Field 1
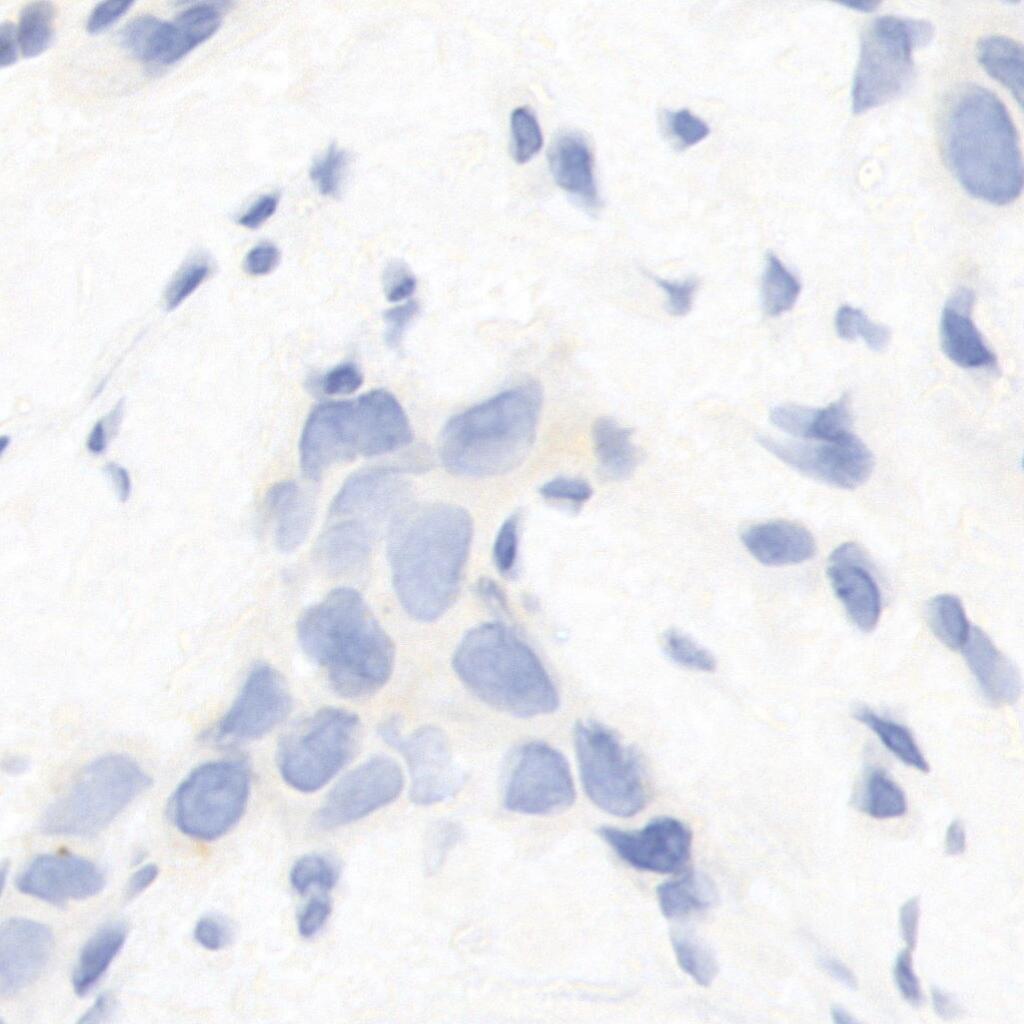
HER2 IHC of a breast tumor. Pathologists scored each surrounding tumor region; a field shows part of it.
IHC score of the tumor region: 0
Interpretation: negative
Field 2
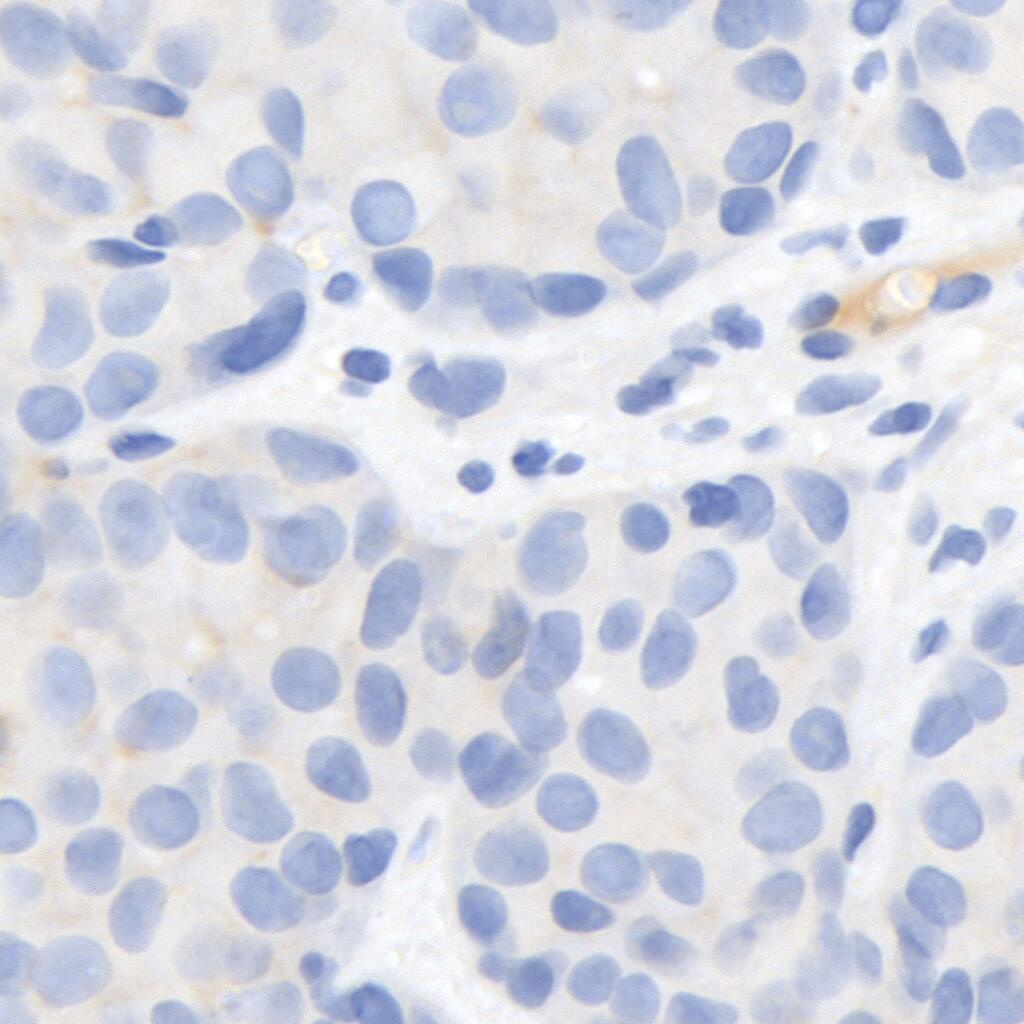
HER2 score of the region: 0
Interpretation: negative
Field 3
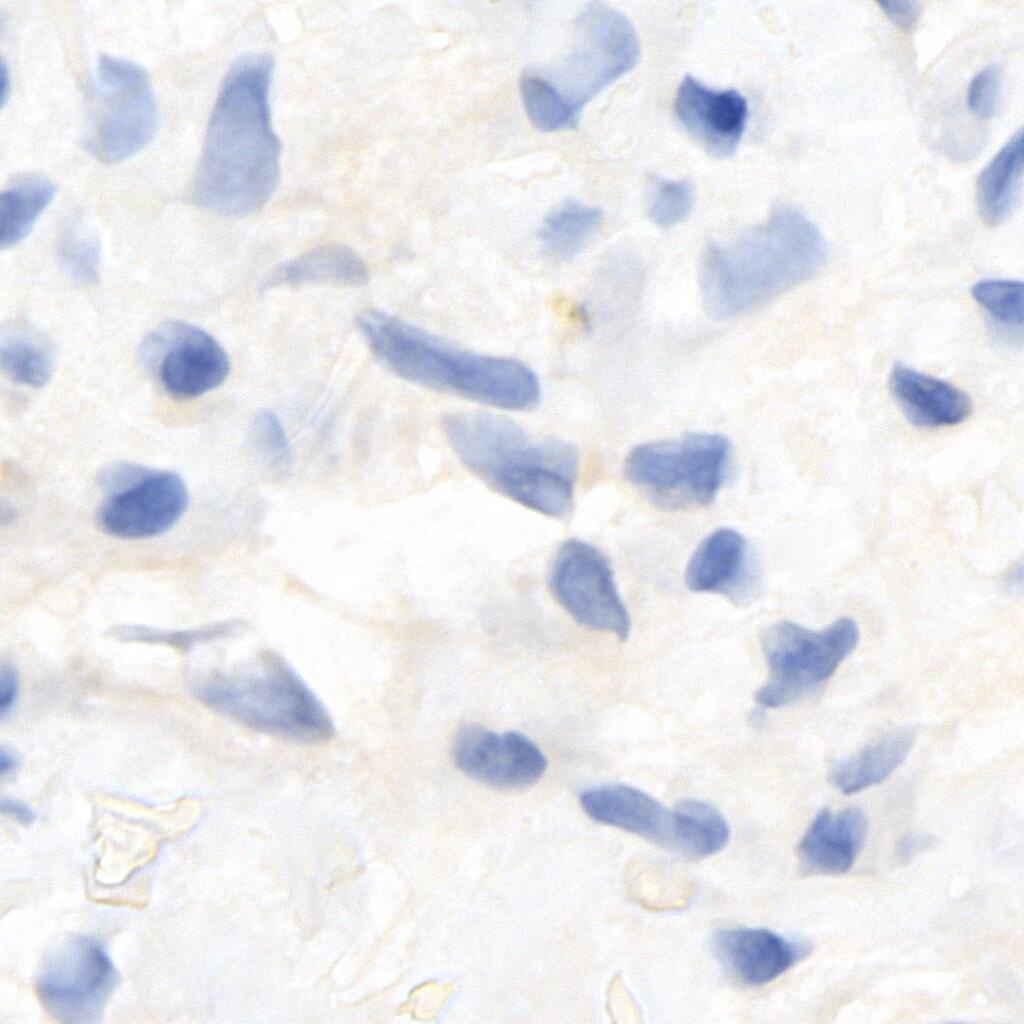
Region's HER2 IHC score: 0
Interpretation: negative